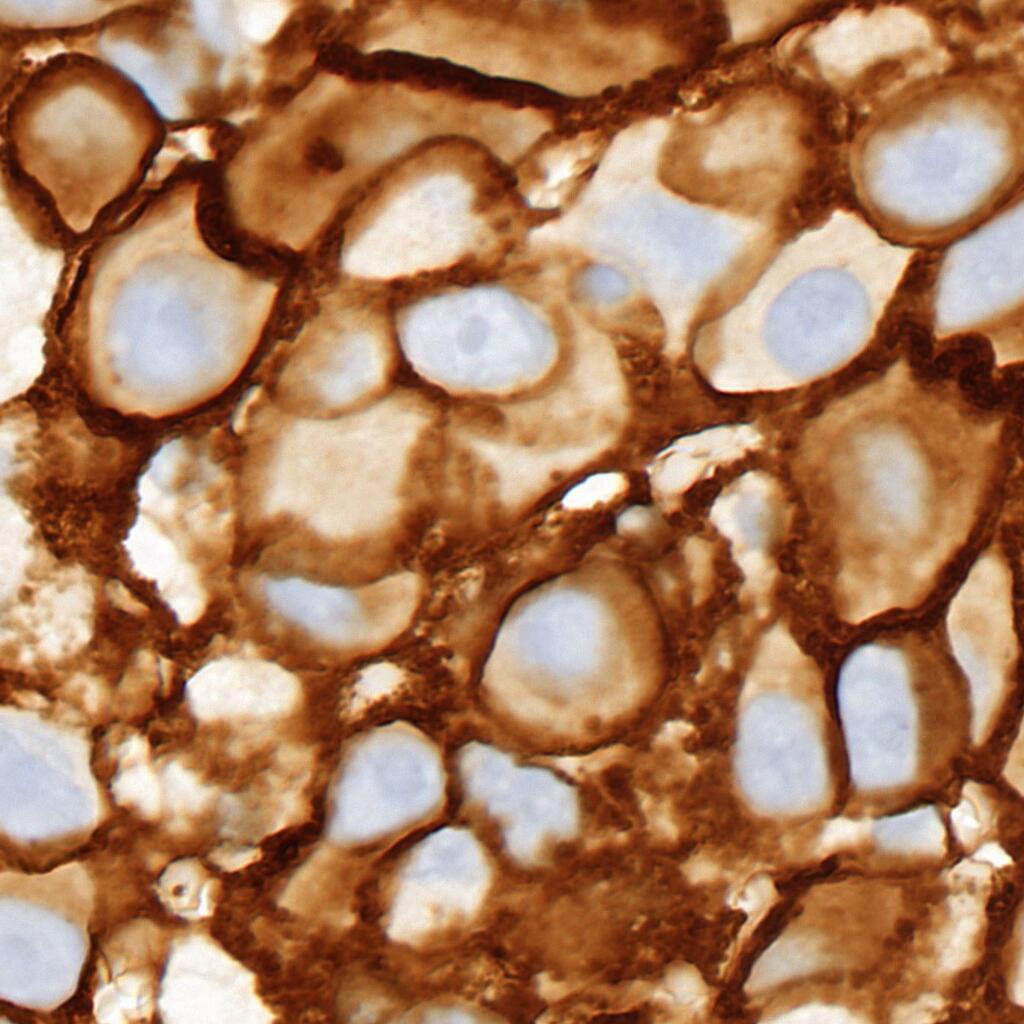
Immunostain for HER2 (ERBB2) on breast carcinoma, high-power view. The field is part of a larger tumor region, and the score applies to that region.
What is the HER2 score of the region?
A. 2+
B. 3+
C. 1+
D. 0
B. 3+